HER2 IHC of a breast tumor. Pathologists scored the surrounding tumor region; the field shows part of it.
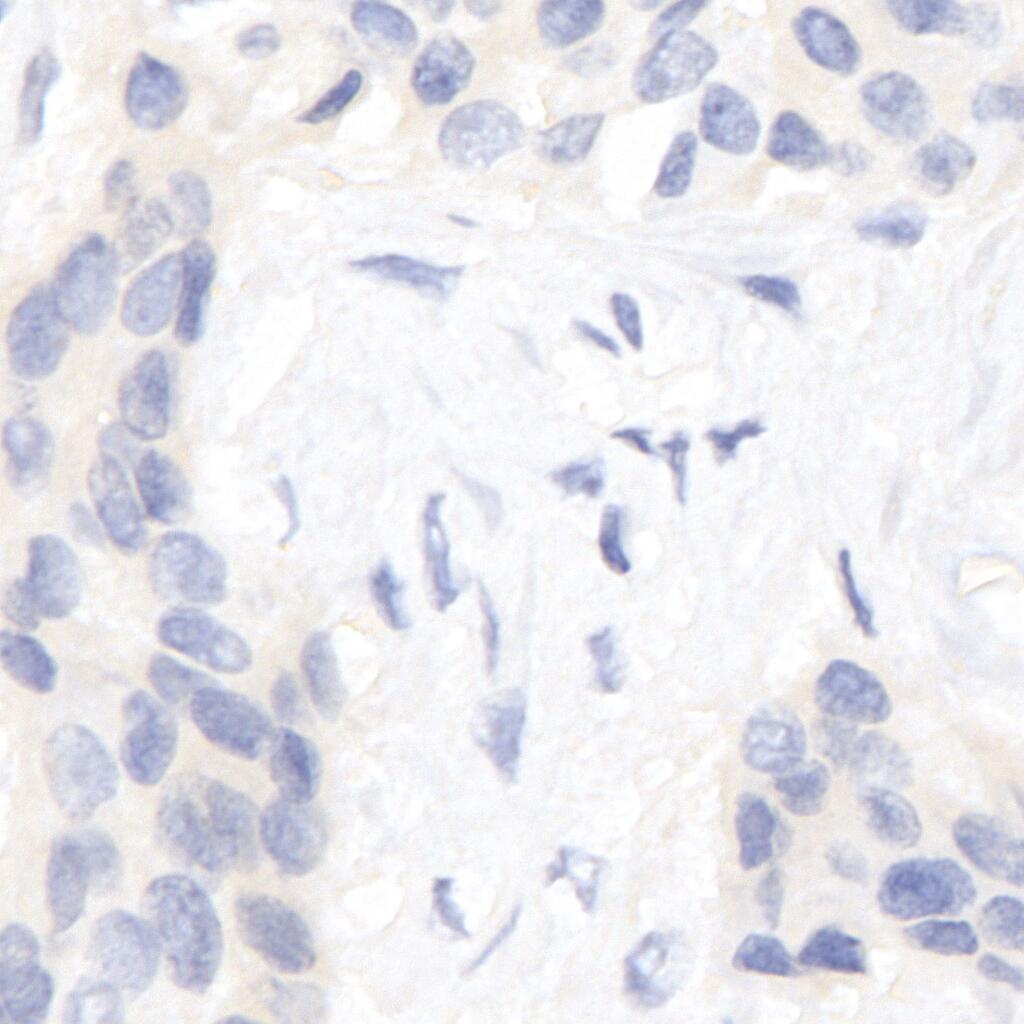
The region is negative for HER2 by immunohistochemistry (score 0).